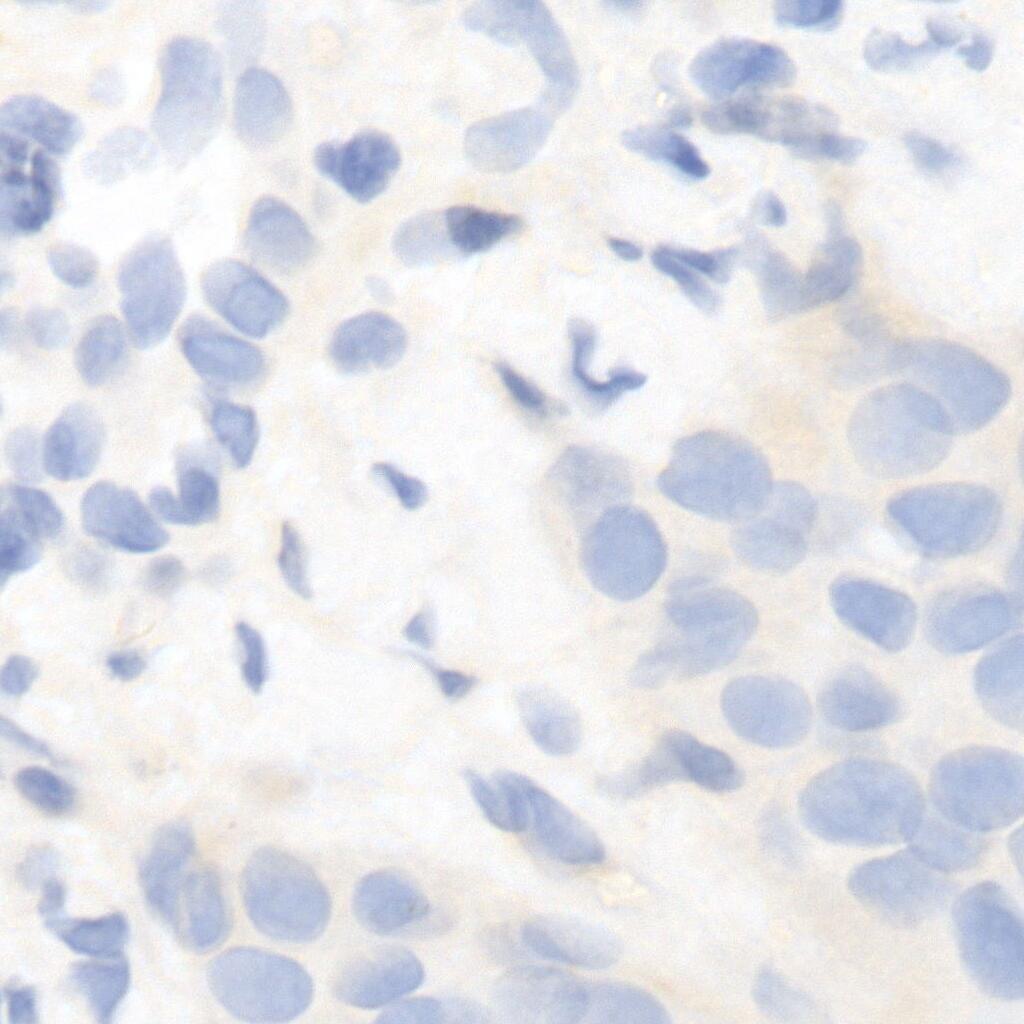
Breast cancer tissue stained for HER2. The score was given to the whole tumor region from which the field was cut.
HER2 score of the region: 0
Interpretation: negative